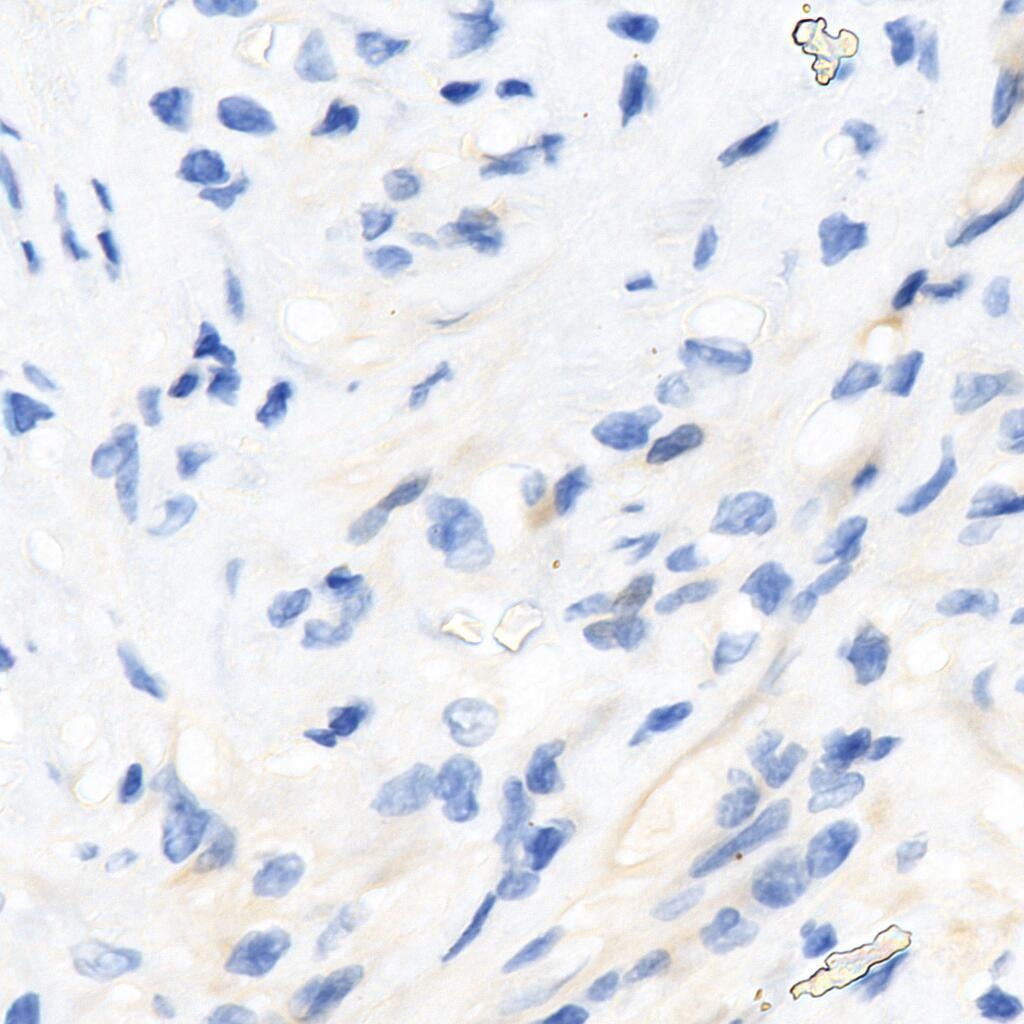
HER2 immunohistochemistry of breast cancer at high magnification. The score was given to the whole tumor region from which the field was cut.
The region scores 0, which is negative.